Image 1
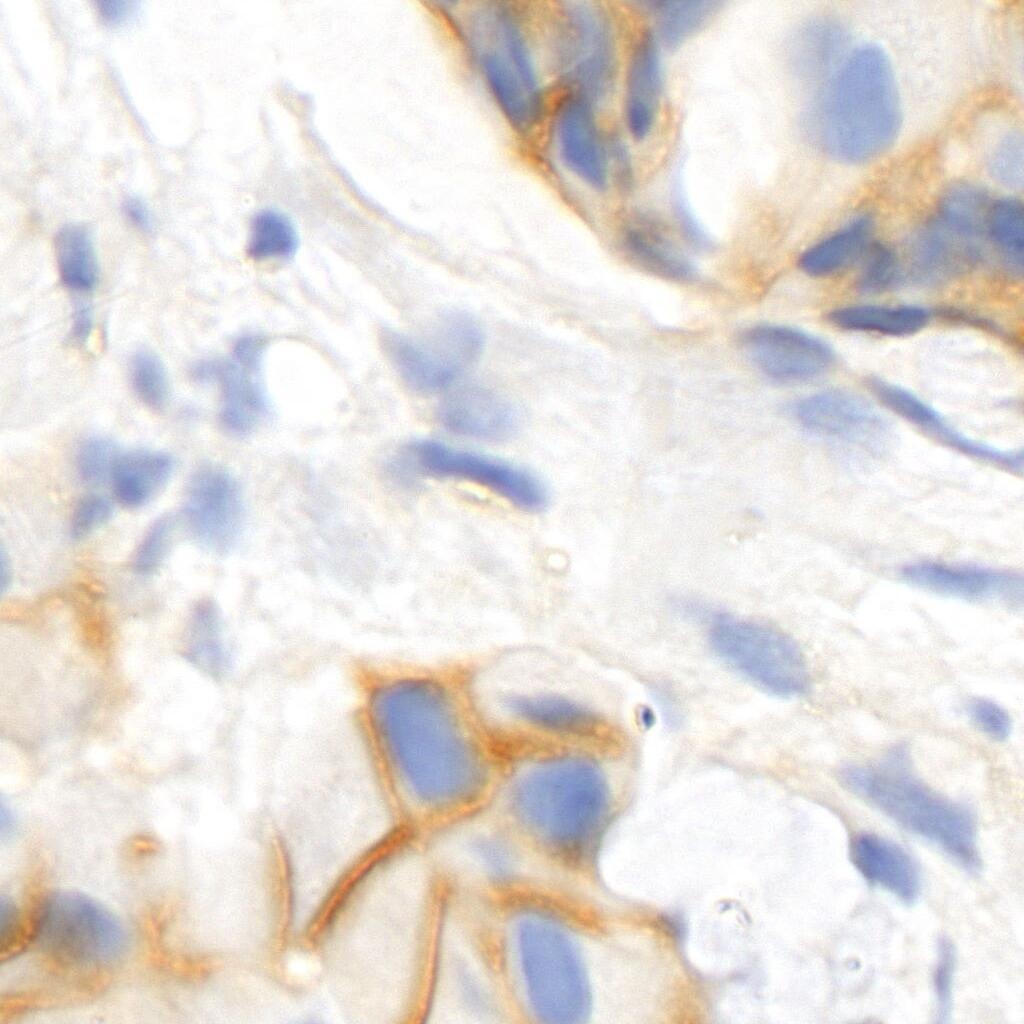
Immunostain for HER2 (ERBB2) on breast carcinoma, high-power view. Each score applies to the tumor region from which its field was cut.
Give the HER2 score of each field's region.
The region scores 2+, which is equivocal.
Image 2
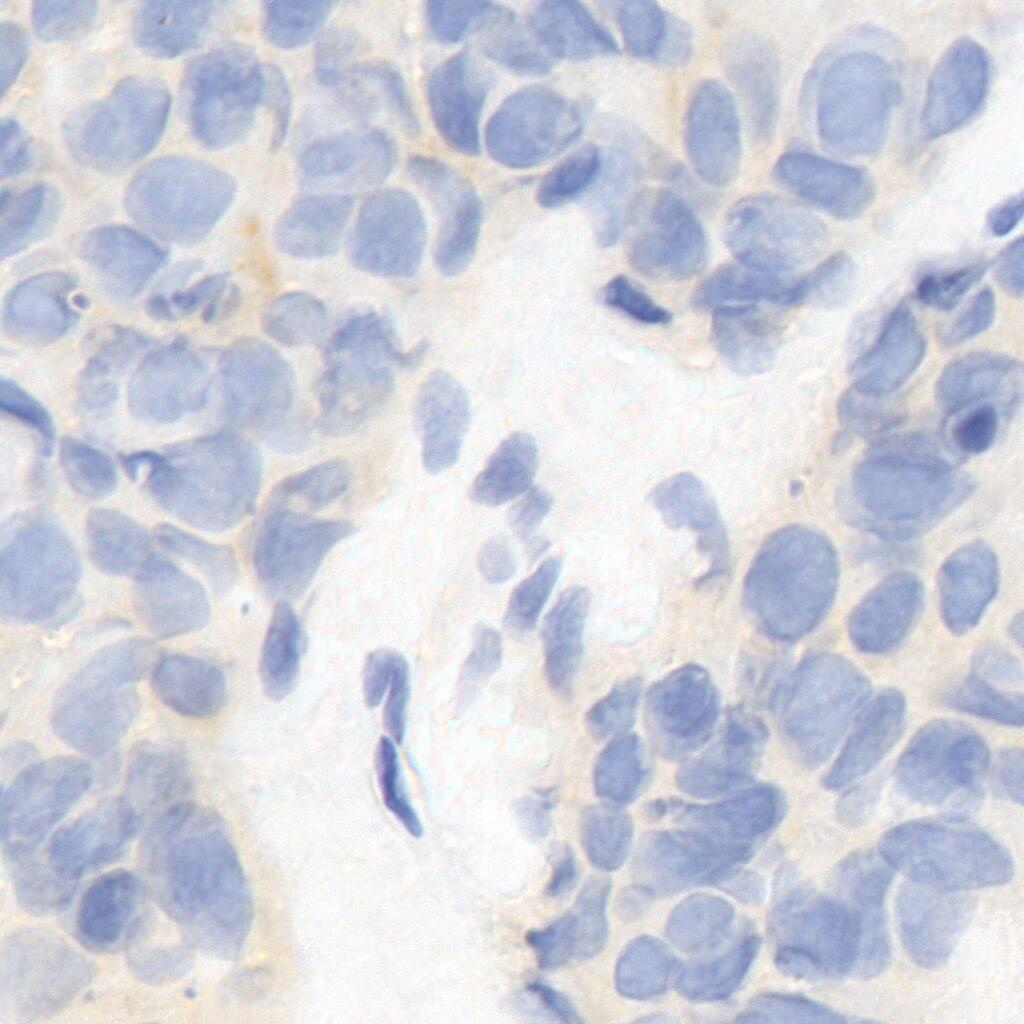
HER2 score of the region: 0, negative.